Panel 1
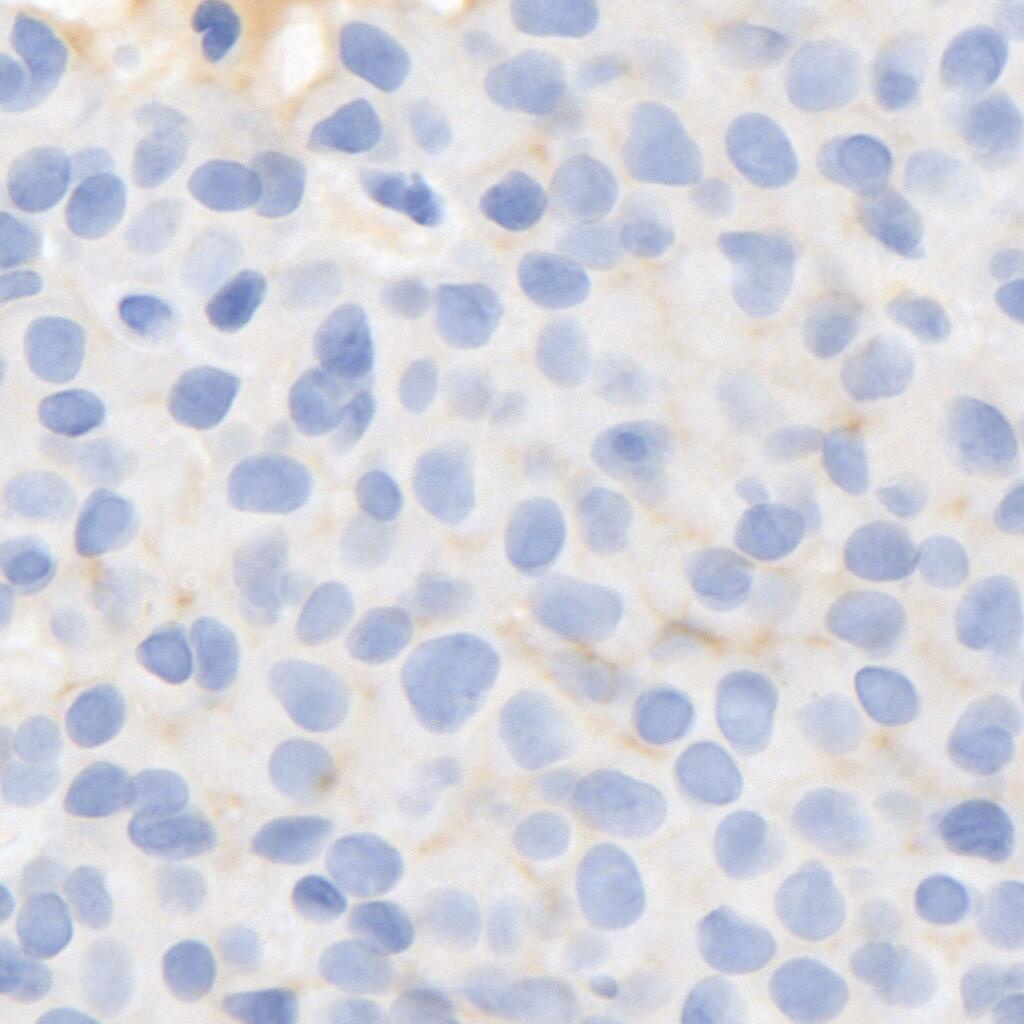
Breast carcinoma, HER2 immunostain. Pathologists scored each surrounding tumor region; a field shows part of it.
Region's HER2 IHC score: 0, negative.
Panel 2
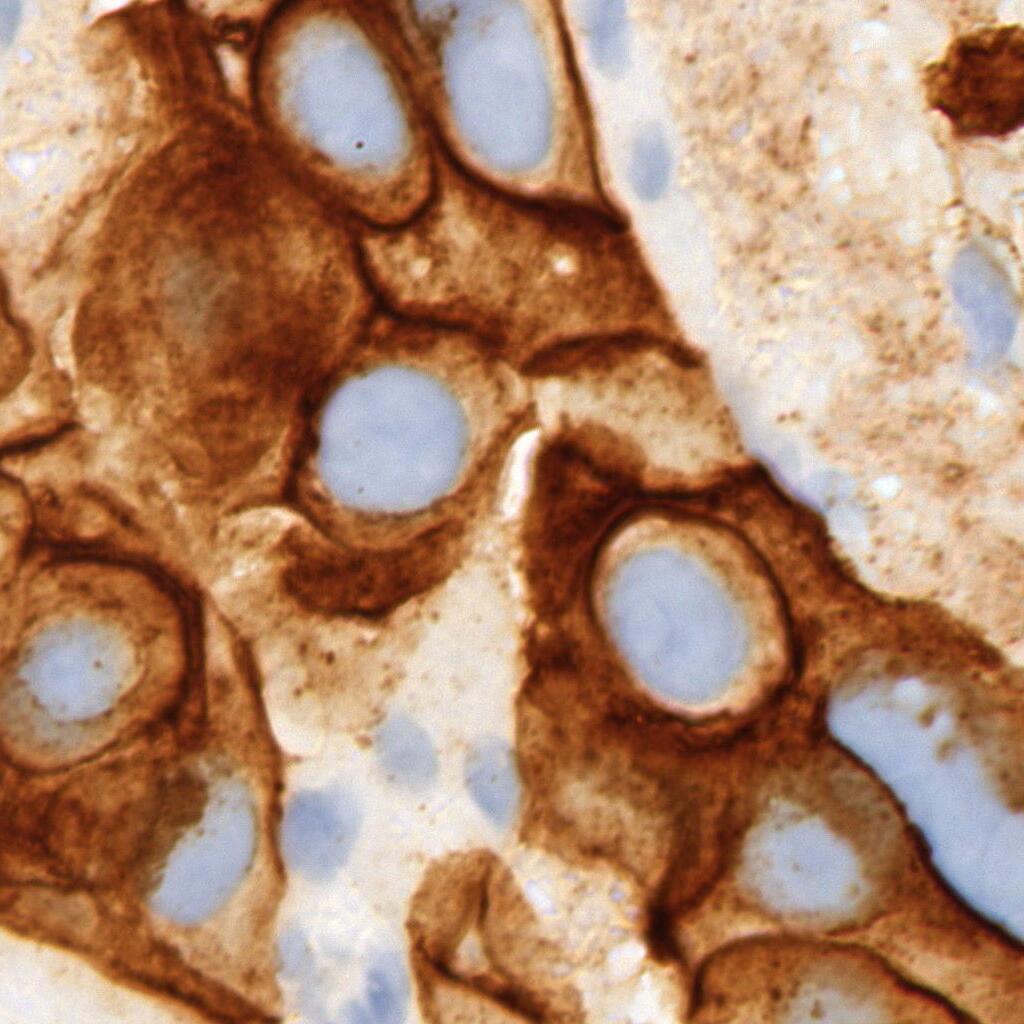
IHC score of the tumor region: 3+ (positive).